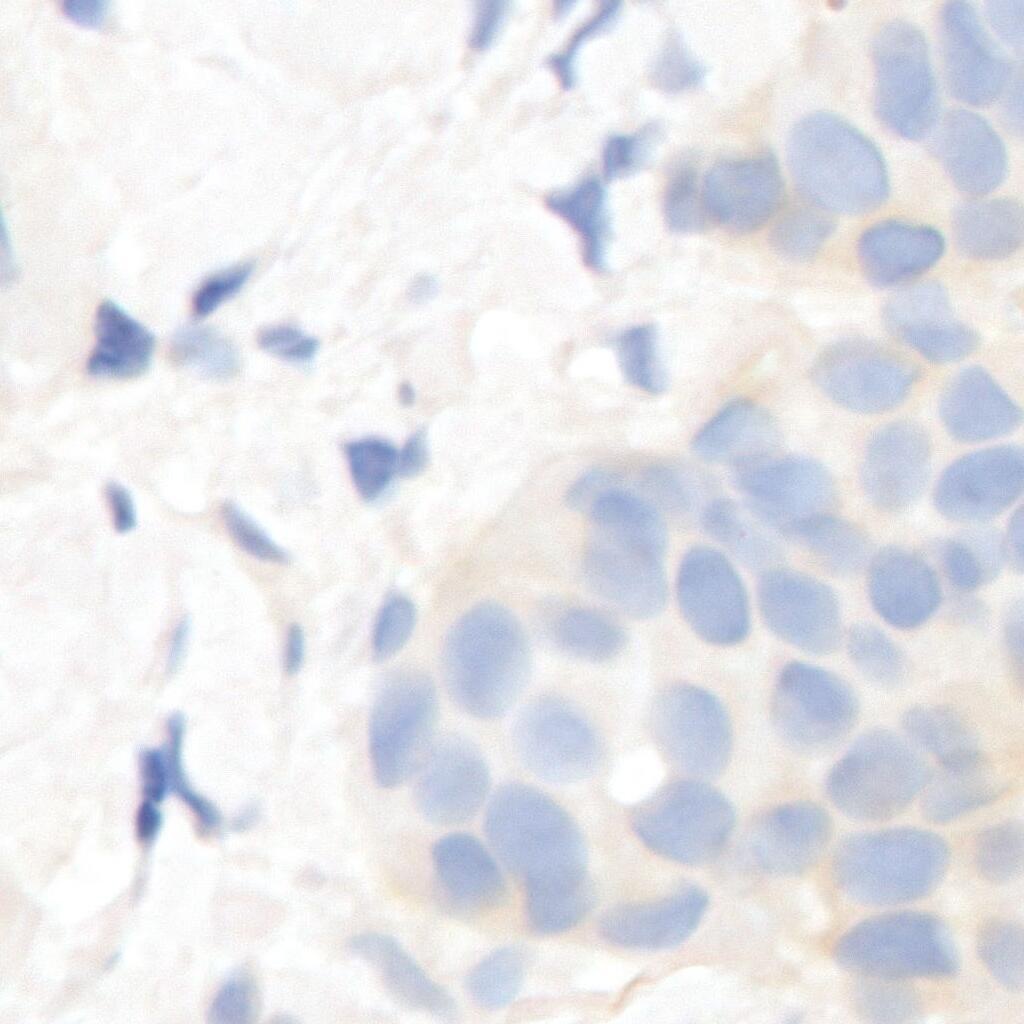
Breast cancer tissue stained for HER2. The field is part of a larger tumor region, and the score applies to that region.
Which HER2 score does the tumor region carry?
HER2 score of the region: 0, negative.